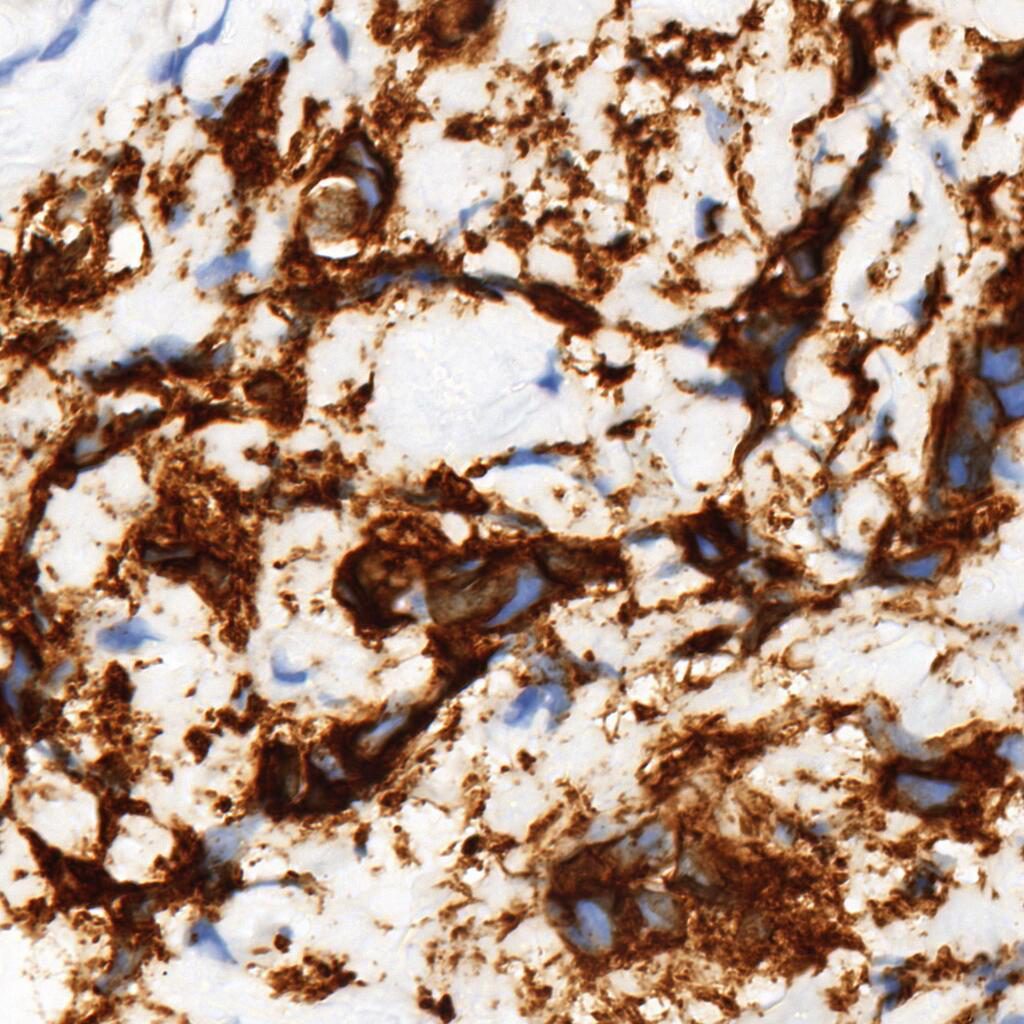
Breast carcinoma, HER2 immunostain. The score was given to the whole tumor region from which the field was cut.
HER2 score of the region: 3+, positive. This score means intense, complete circumferential membrane staining in over 10% of tumor cells.